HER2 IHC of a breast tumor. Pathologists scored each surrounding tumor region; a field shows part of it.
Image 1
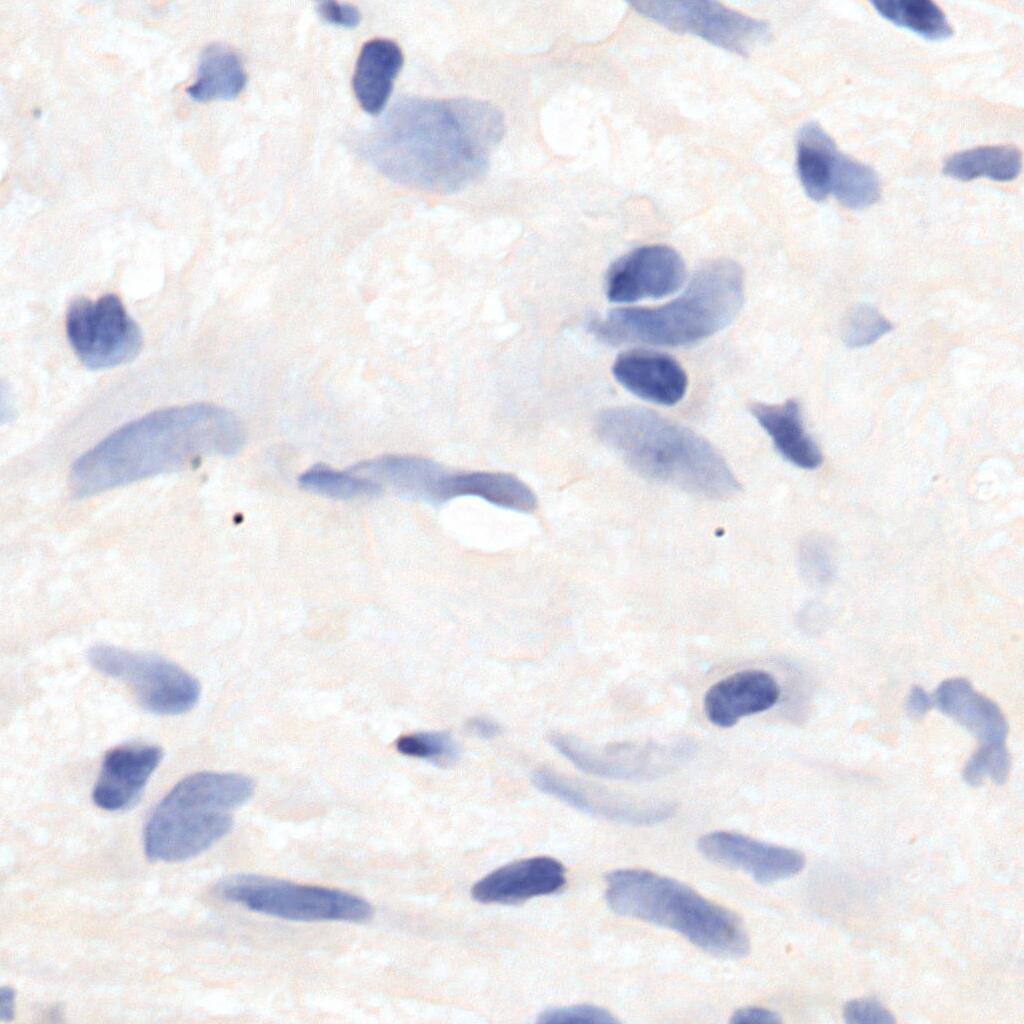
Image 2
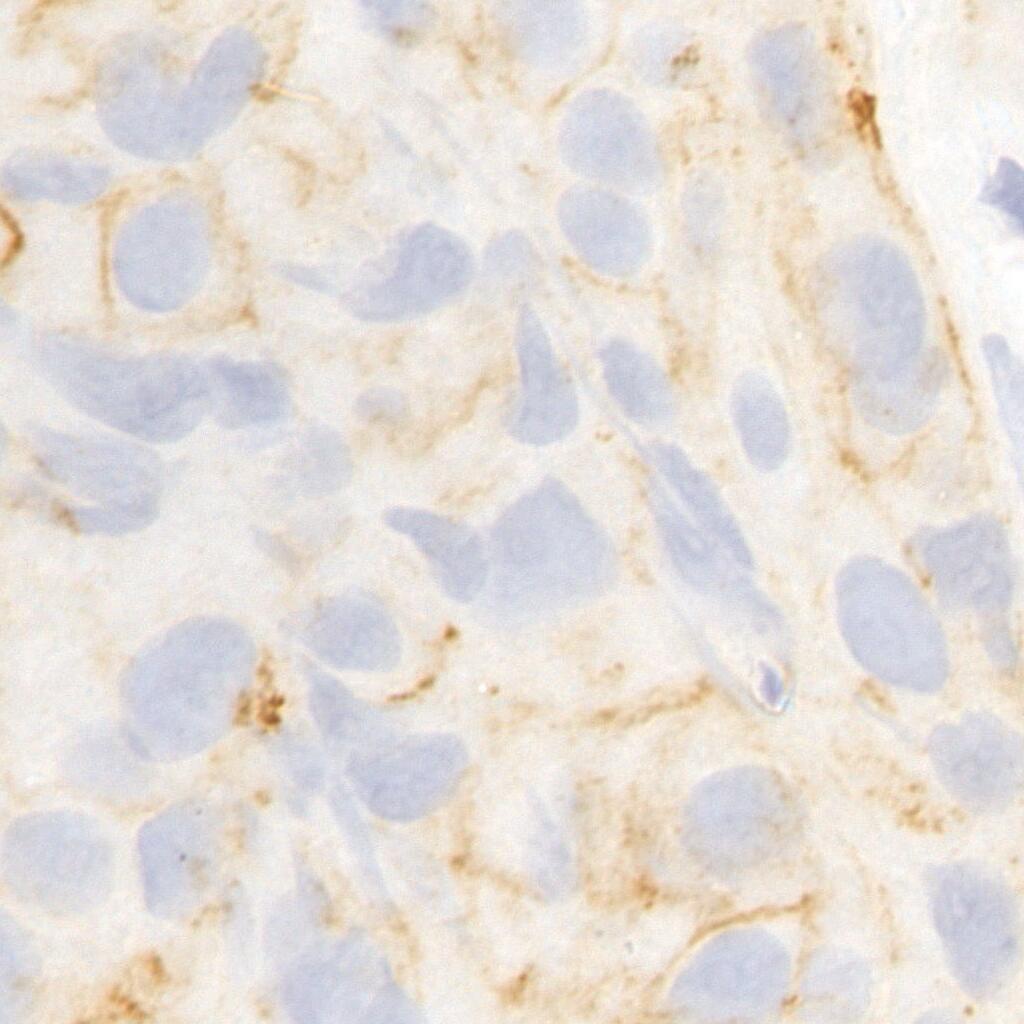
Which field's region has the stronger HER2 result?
The region of Image 2 (1+) scores higher than the region of Image 1 (0).
Image 1: negative.
Image 2: negative.